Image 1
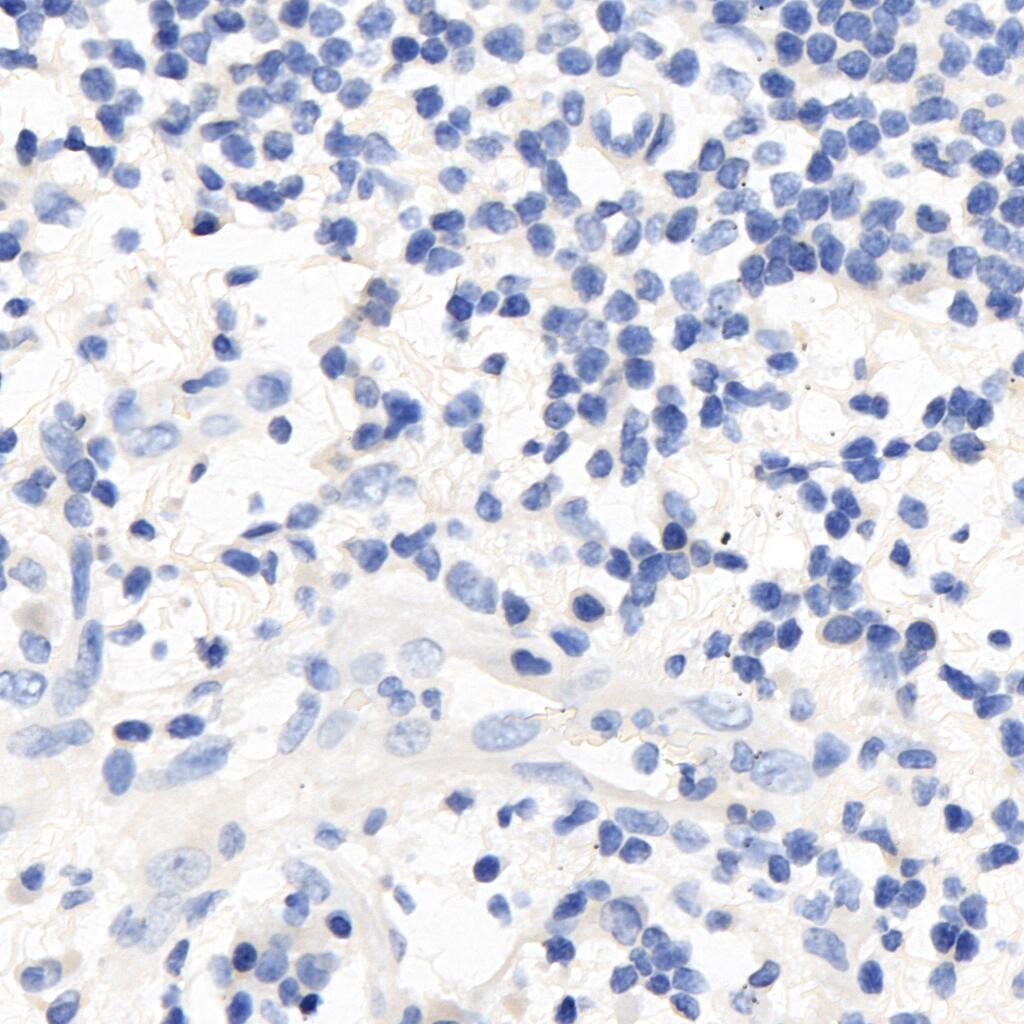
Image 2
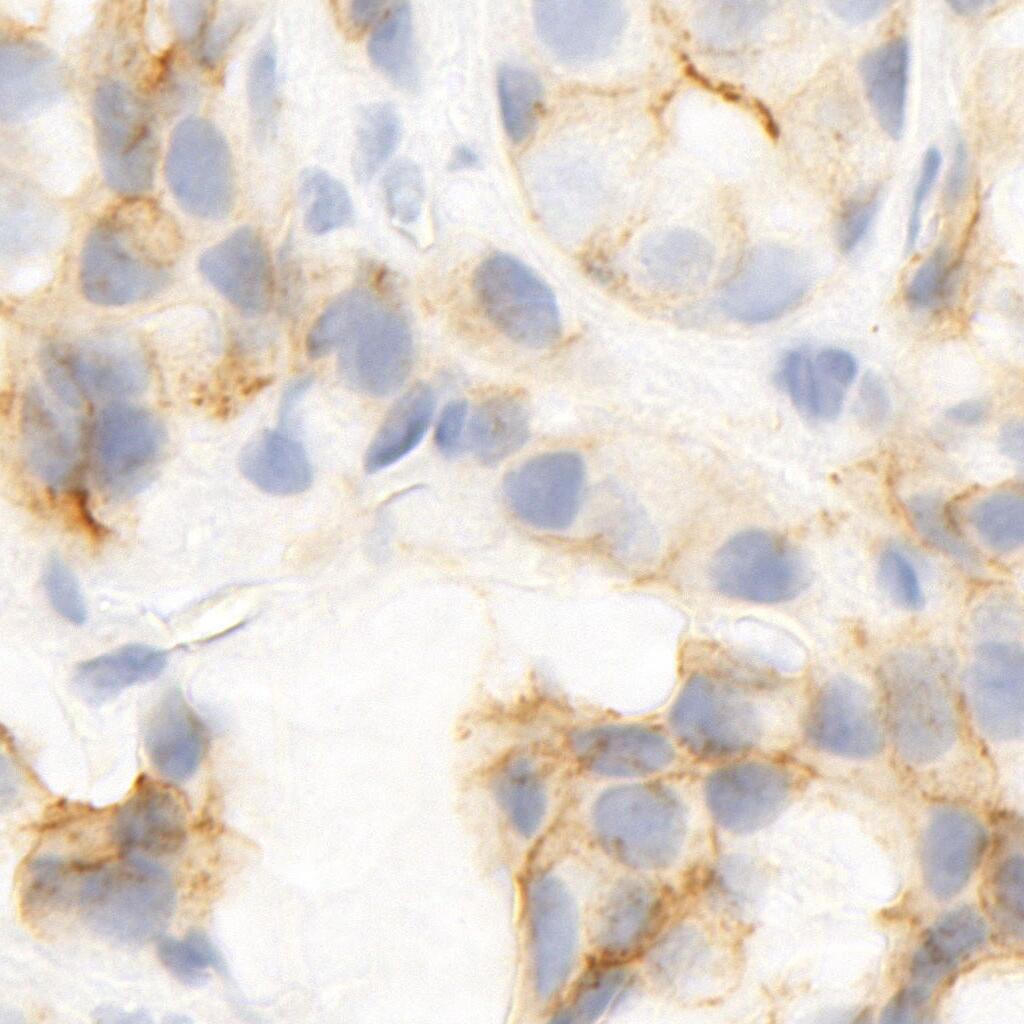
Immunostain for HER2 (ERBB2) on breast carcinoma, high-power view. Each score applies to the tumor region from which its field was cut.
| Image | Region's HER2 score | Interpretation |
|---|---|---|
| 1 | 0 | negative |
| 2 | 1+ | negative |